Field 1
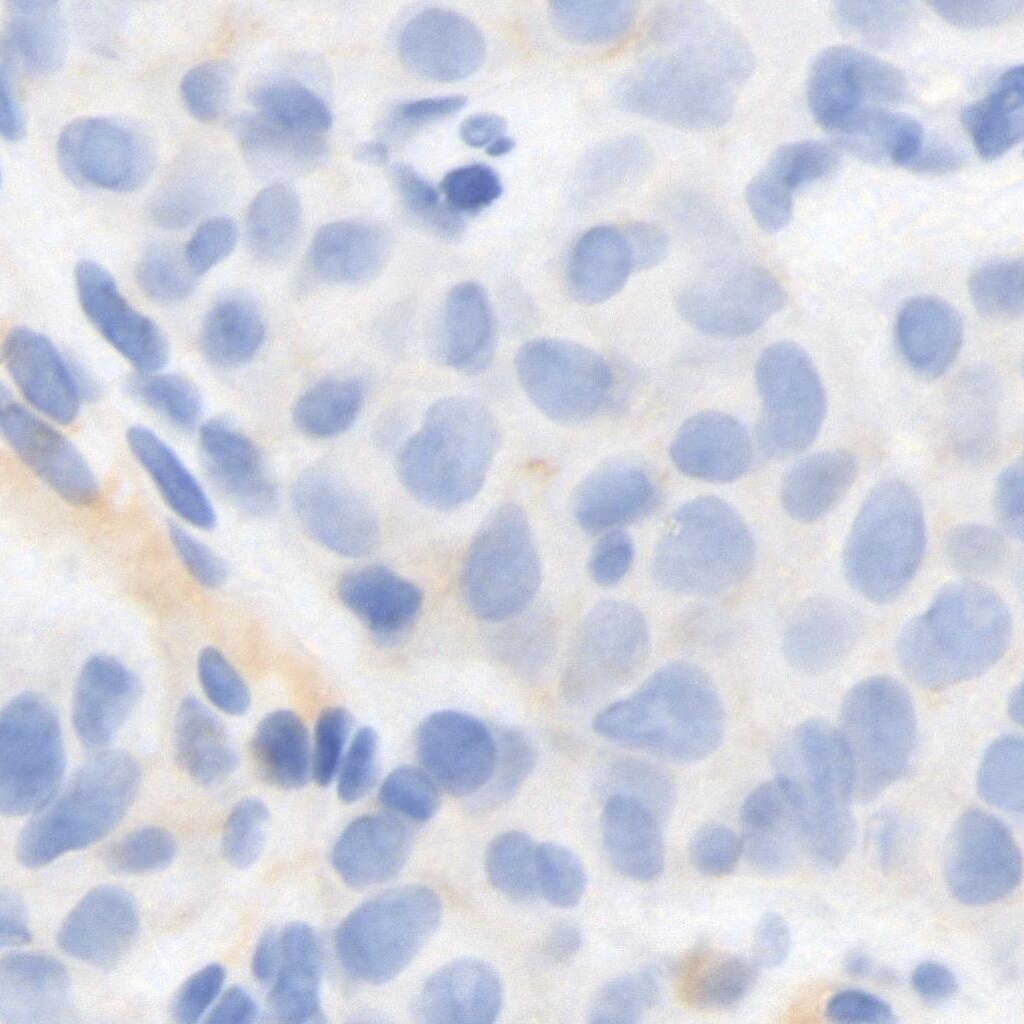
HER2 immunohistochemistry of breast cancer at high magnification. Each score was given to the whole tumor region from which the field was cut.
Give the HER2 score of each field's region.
The region is negative for HER2 by immunohistochemistry (score 0).
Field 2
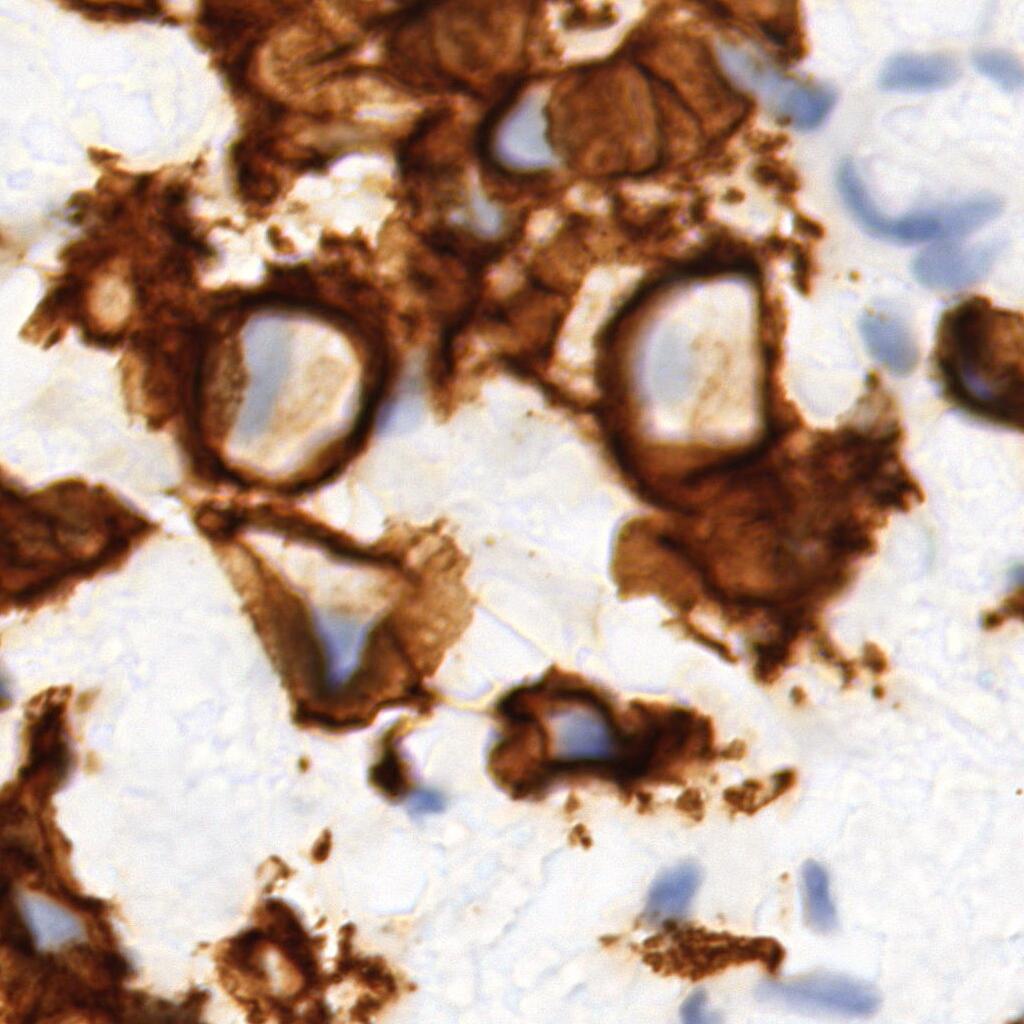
The region is positive for HER2 by immunohistochemistry (score 3+).
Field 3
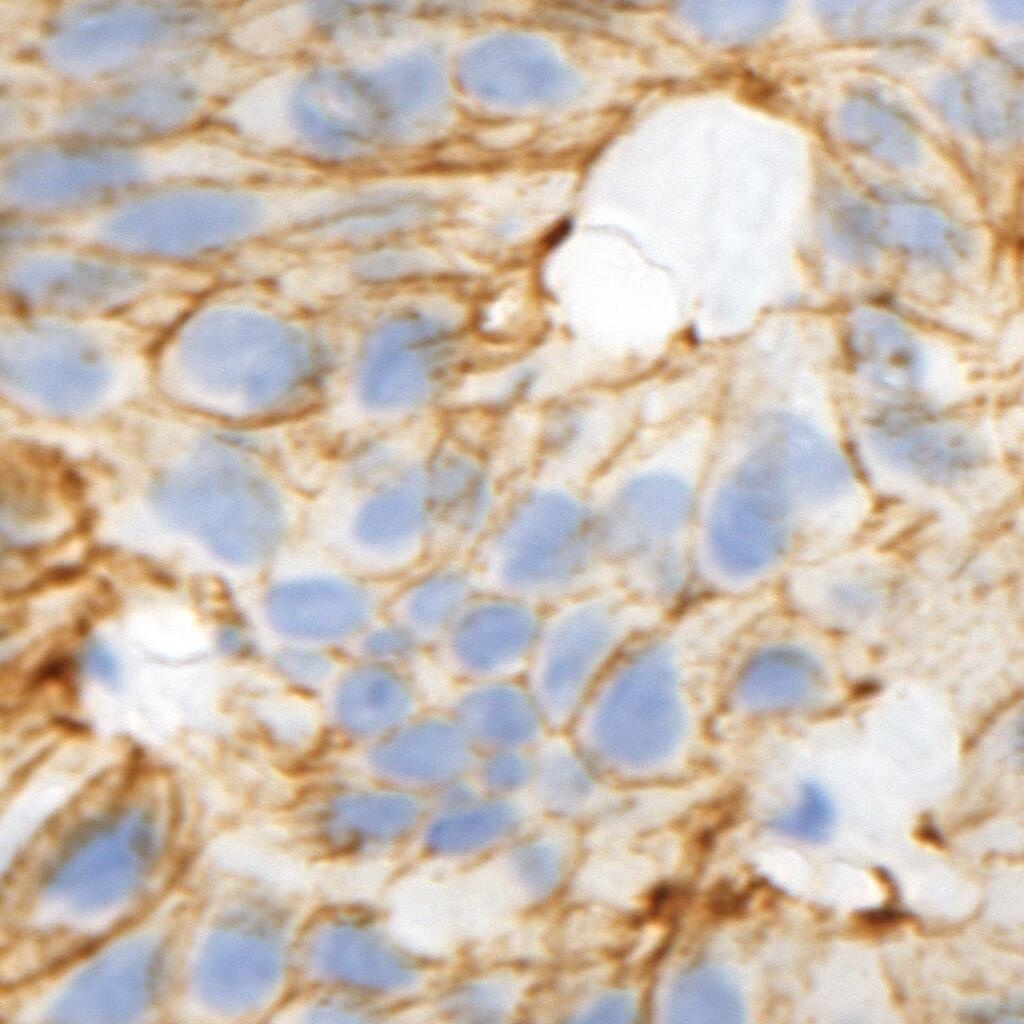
HER2 score of the region: 2+ (equivocal).